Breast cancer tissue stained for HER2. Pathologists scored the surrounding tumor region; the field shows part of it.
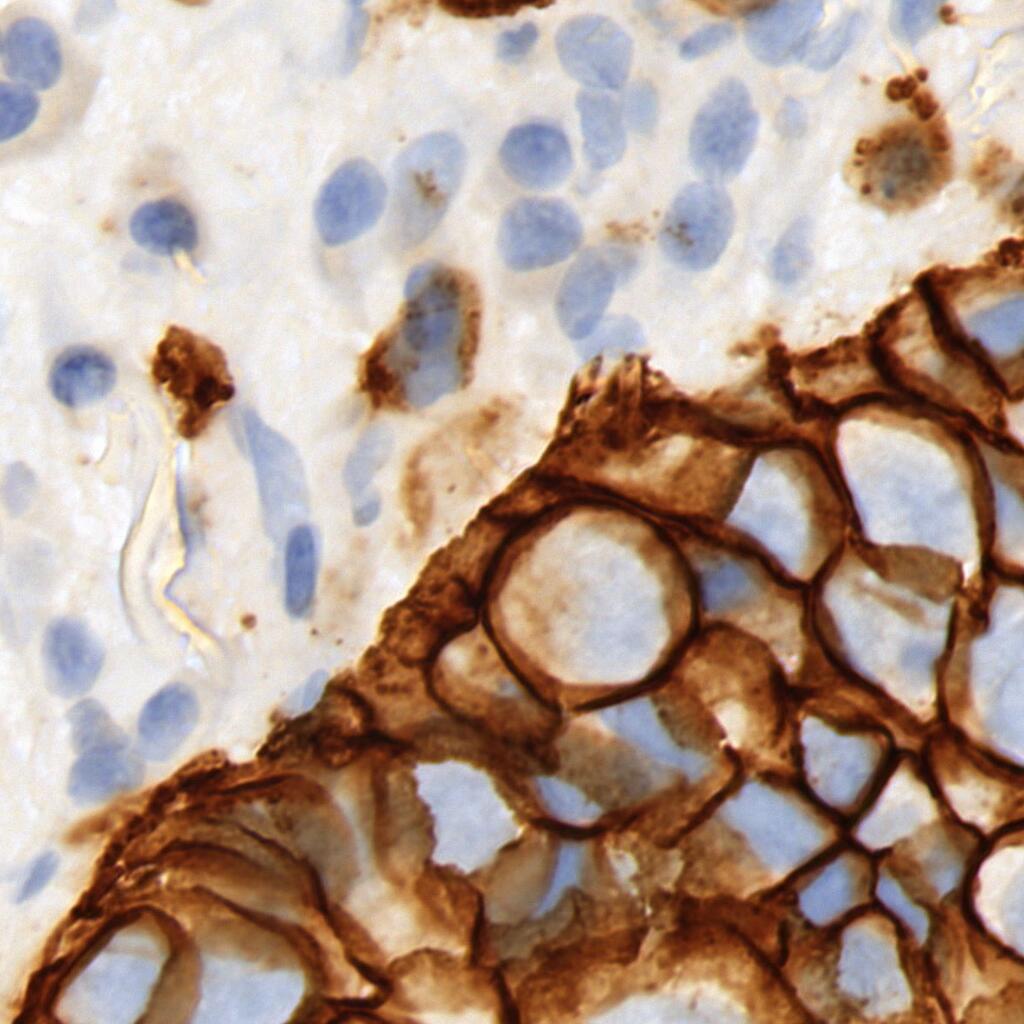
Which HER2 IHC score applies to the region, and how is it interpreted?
The region is positive for HER2 by immunohistochemistry (score 3+). One field does not decide a patient's score, which is read over all tumor cells in the specimen.